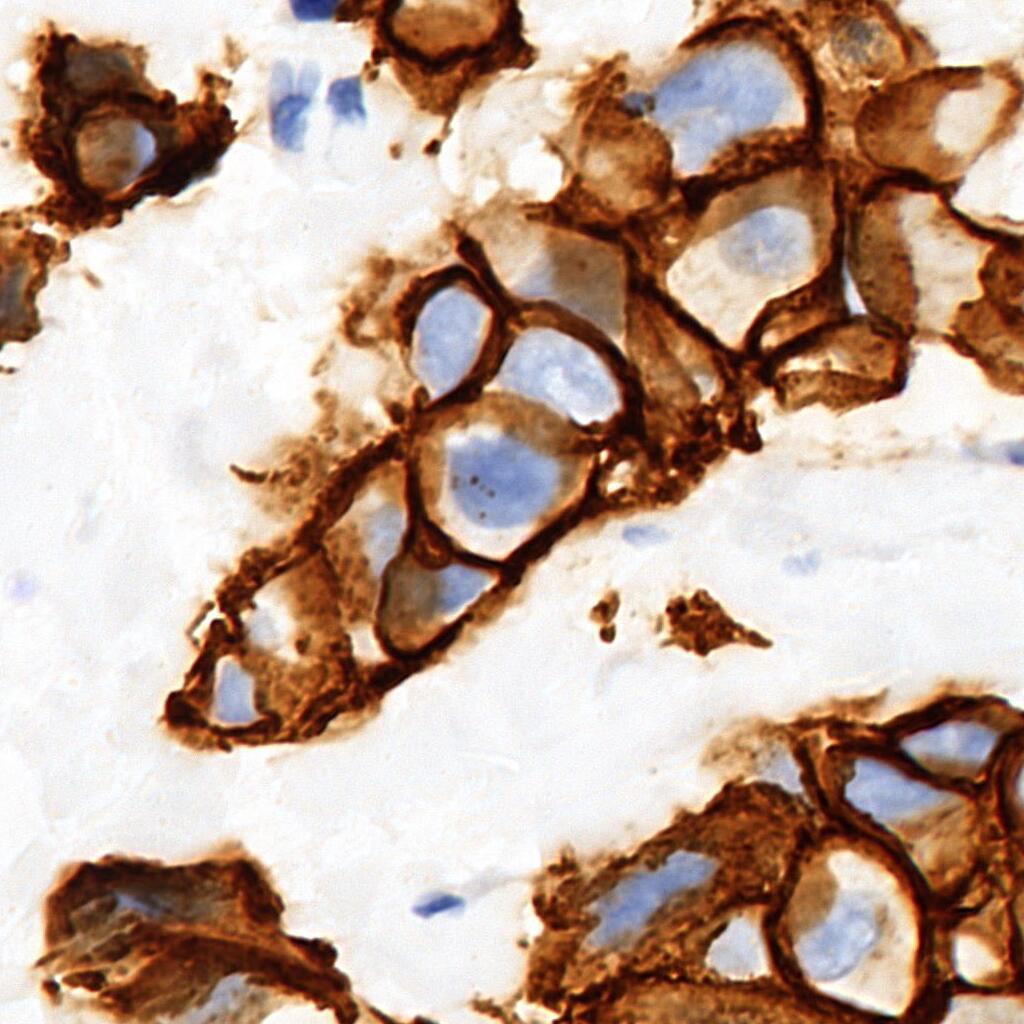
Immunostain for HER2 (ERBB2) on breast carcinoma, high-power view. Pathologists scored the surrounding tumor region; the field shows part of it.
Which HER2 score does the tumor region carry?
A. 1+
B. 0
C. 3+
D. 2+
C. 3+